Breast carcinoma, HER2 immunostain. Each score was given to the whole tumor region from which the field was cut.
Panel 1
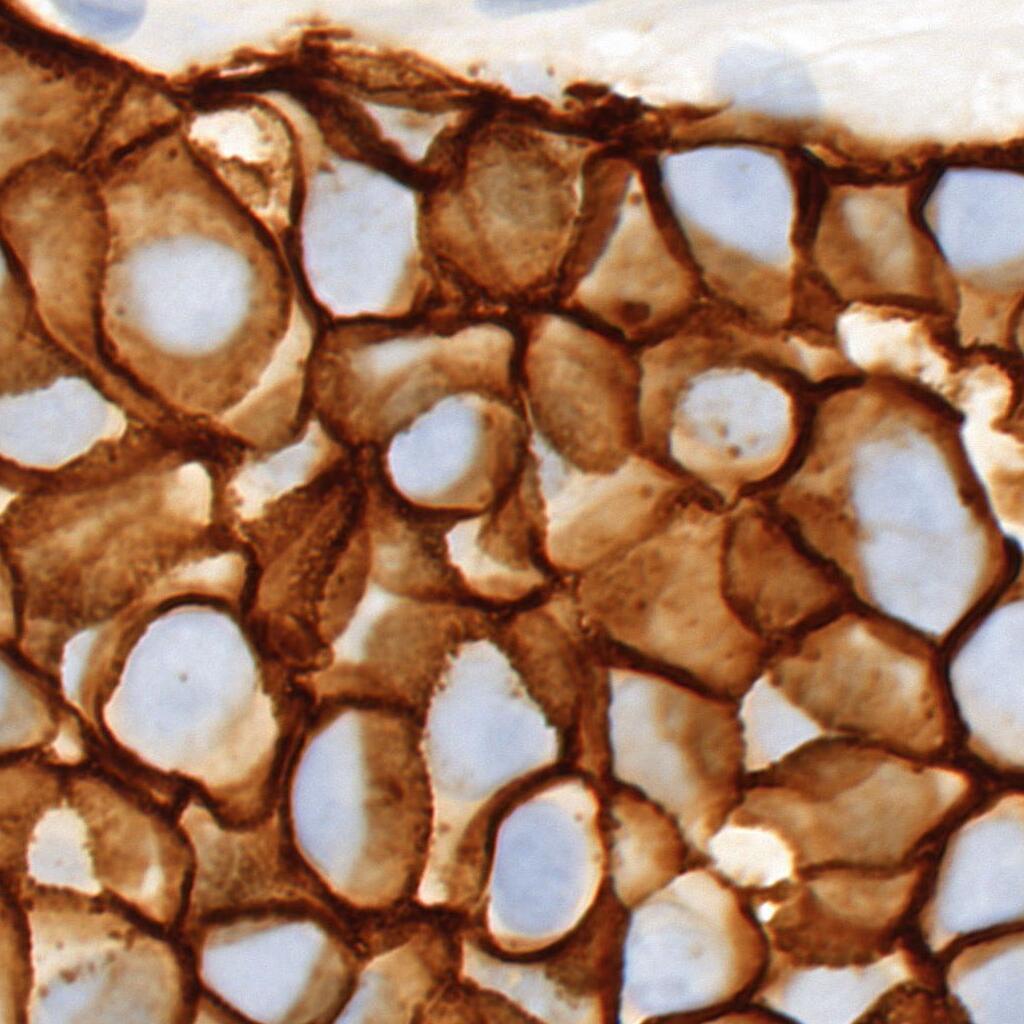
Region's HER2 IHC score: 3+, positive.
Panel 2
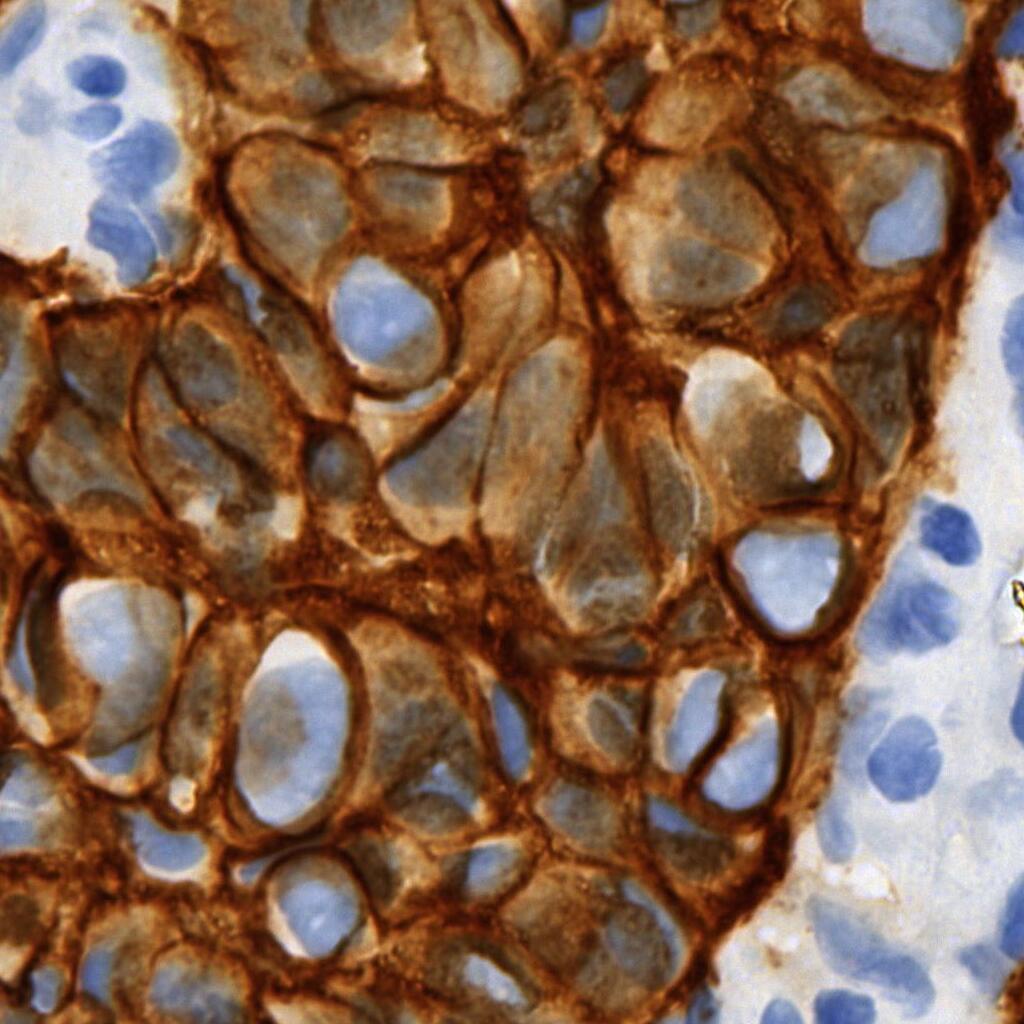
The region is positive for HER2 by immunohistochemistry (score 3+).